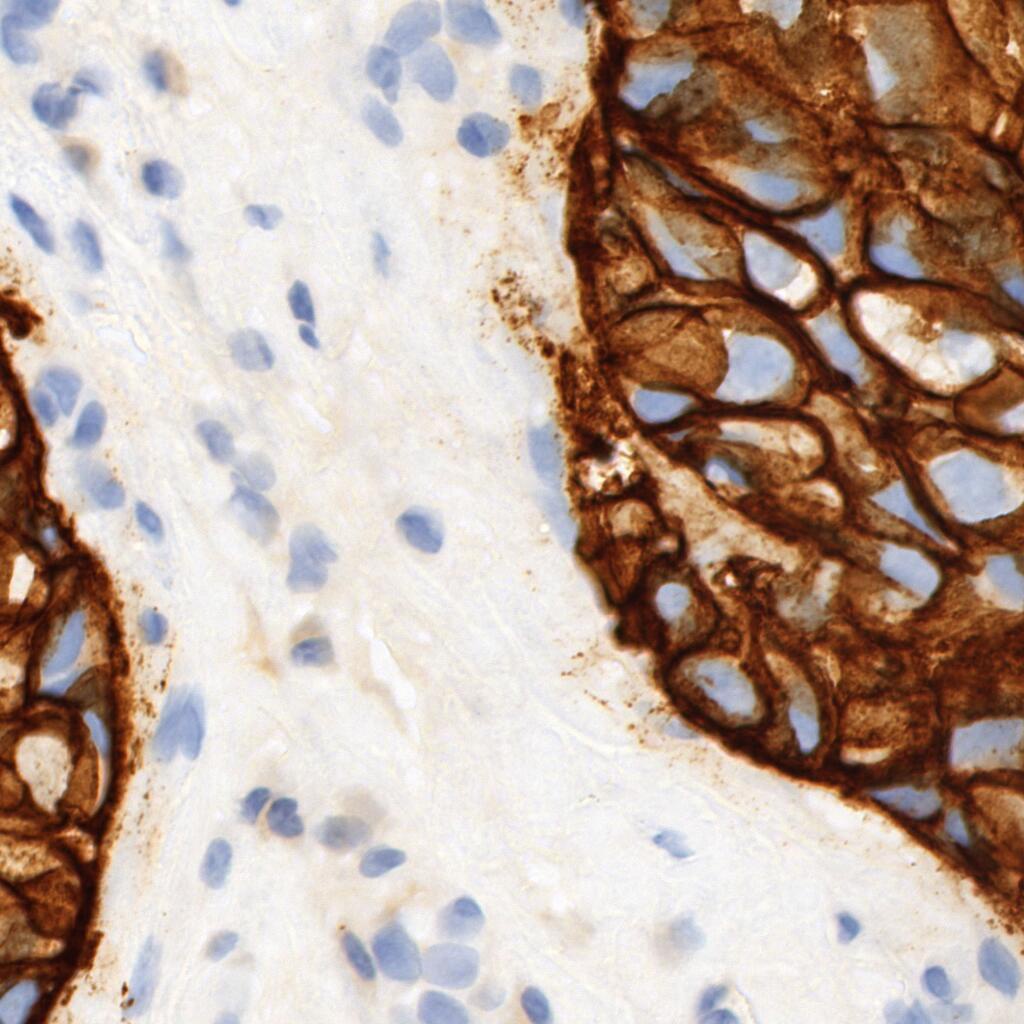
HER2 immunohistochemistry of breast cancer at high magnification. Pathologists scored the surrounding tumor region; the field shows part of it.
The region scores 3+, a score defined as intense, complete circumferential membrane staining in over 10% of tumor cells. The result is positive.